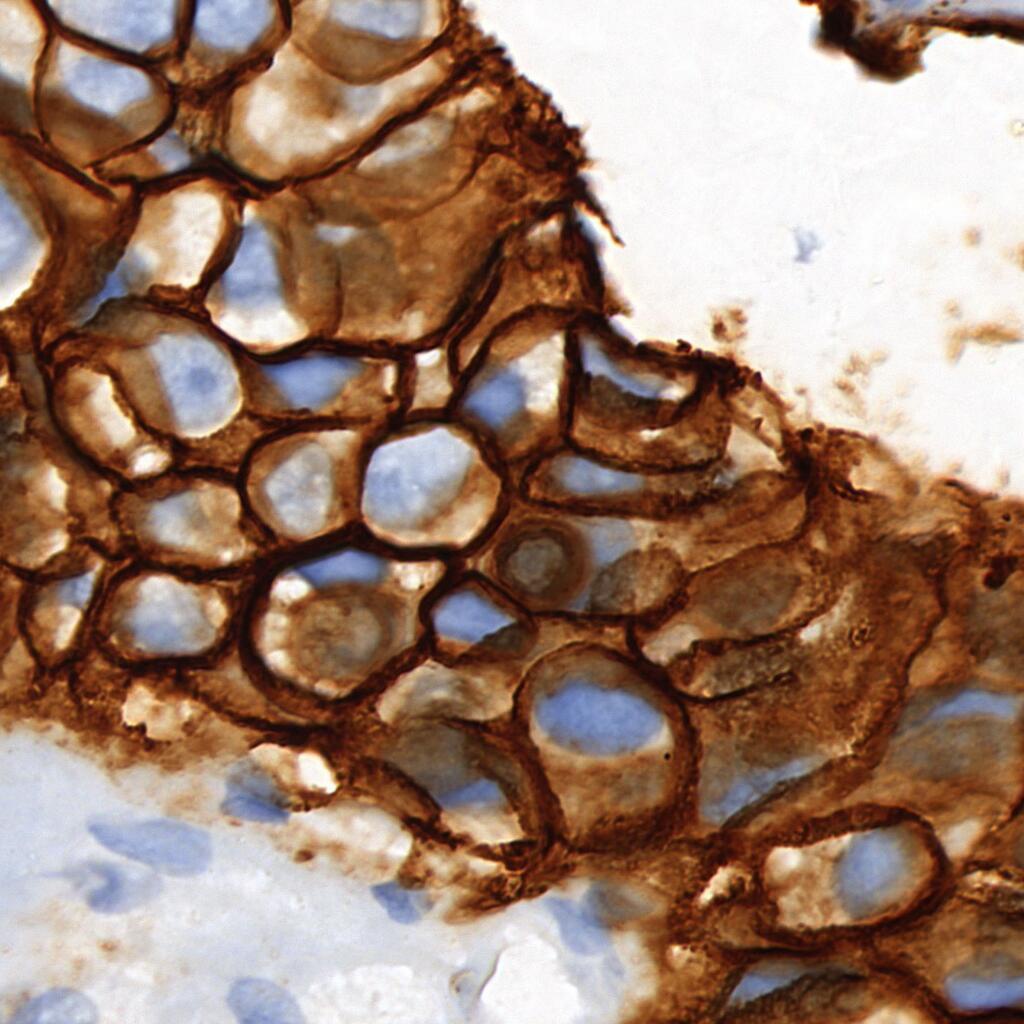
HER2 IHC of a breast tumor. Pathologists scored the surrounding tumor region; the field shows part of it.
The region scores 3+, a score defined as strong, complete circumferential membrane staining in more than 10% of tumor cells. The result is positive. One field does not decide a patient's score, which is read over all tumor cells in the specimen.